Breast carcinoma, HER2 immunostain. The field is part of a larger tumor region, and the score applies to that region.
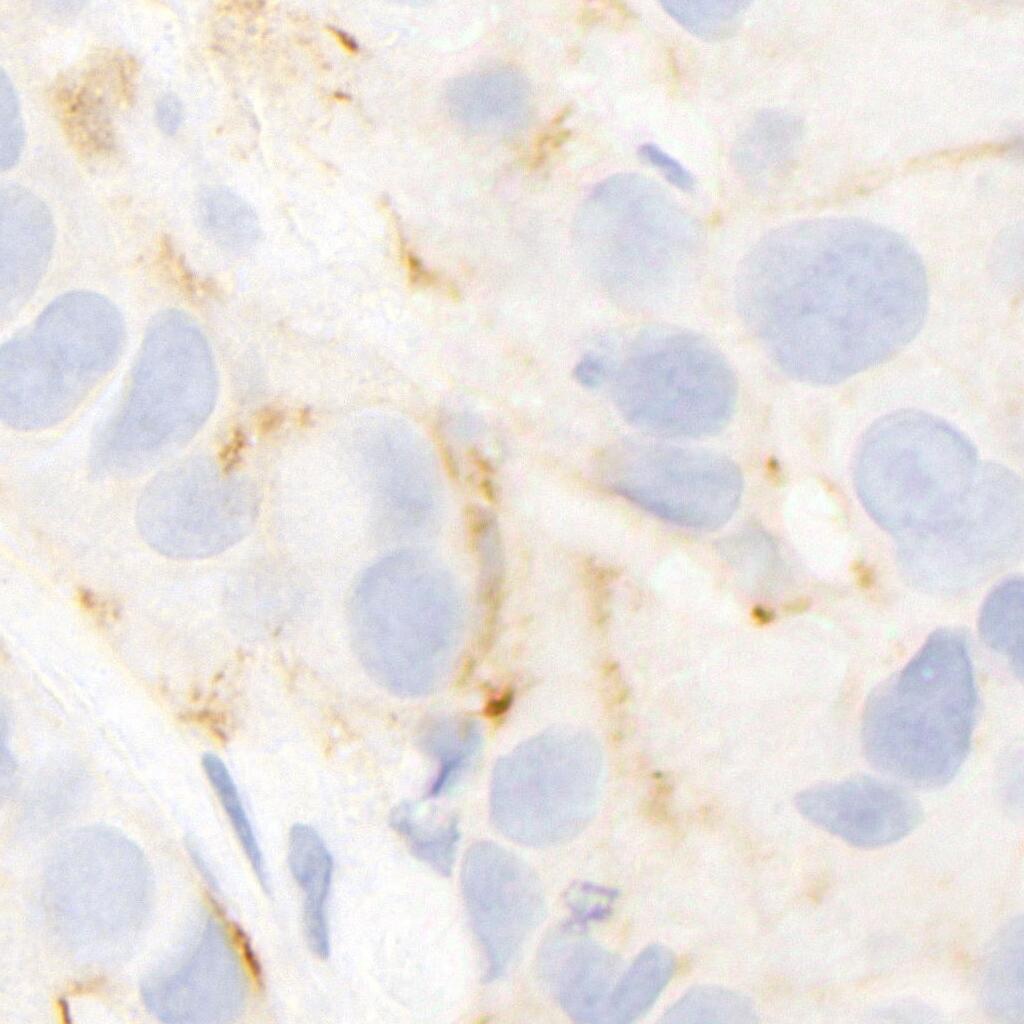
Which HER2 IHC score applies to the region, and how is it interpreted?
IHC score of the tumor region: 1+, negative. This score means faint or weak, incomplete membrane staining. One field does not decide a patient's score, which is read over all tumor cells in the specimen.